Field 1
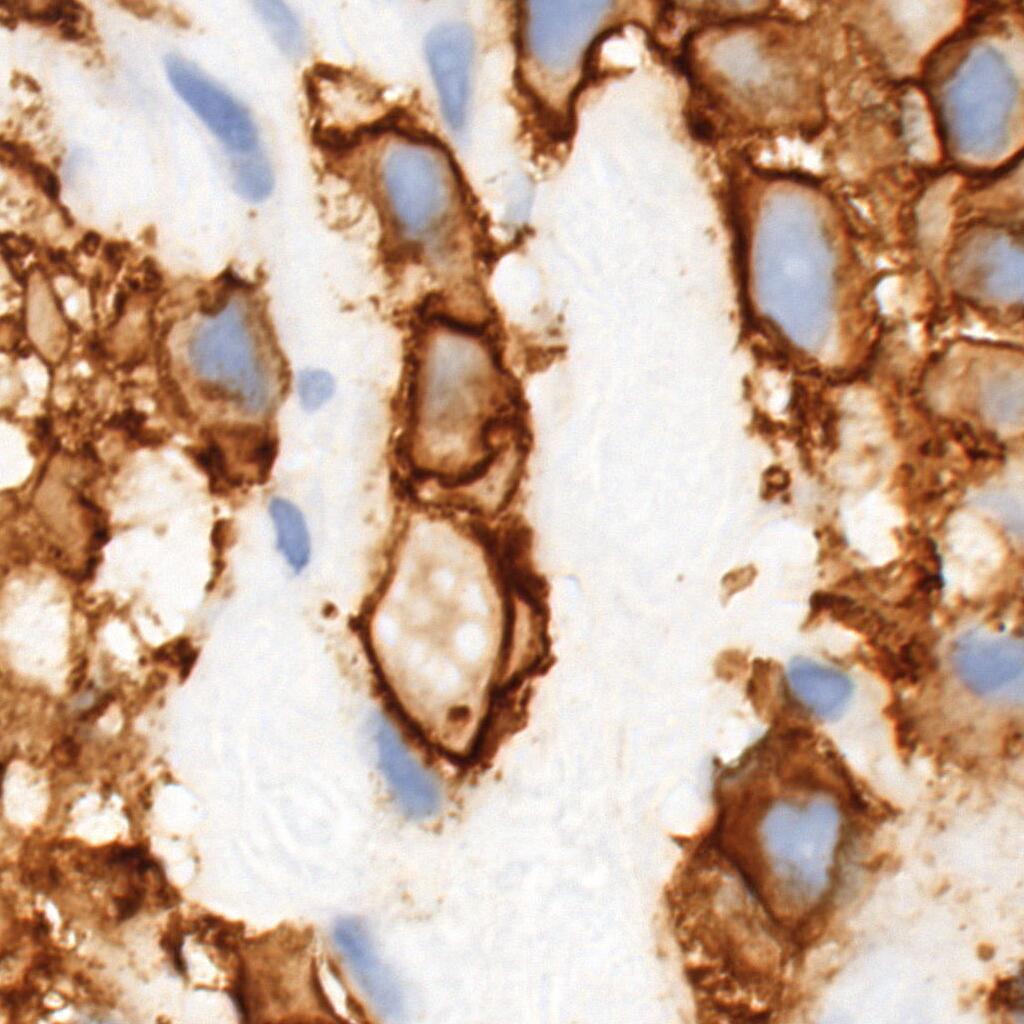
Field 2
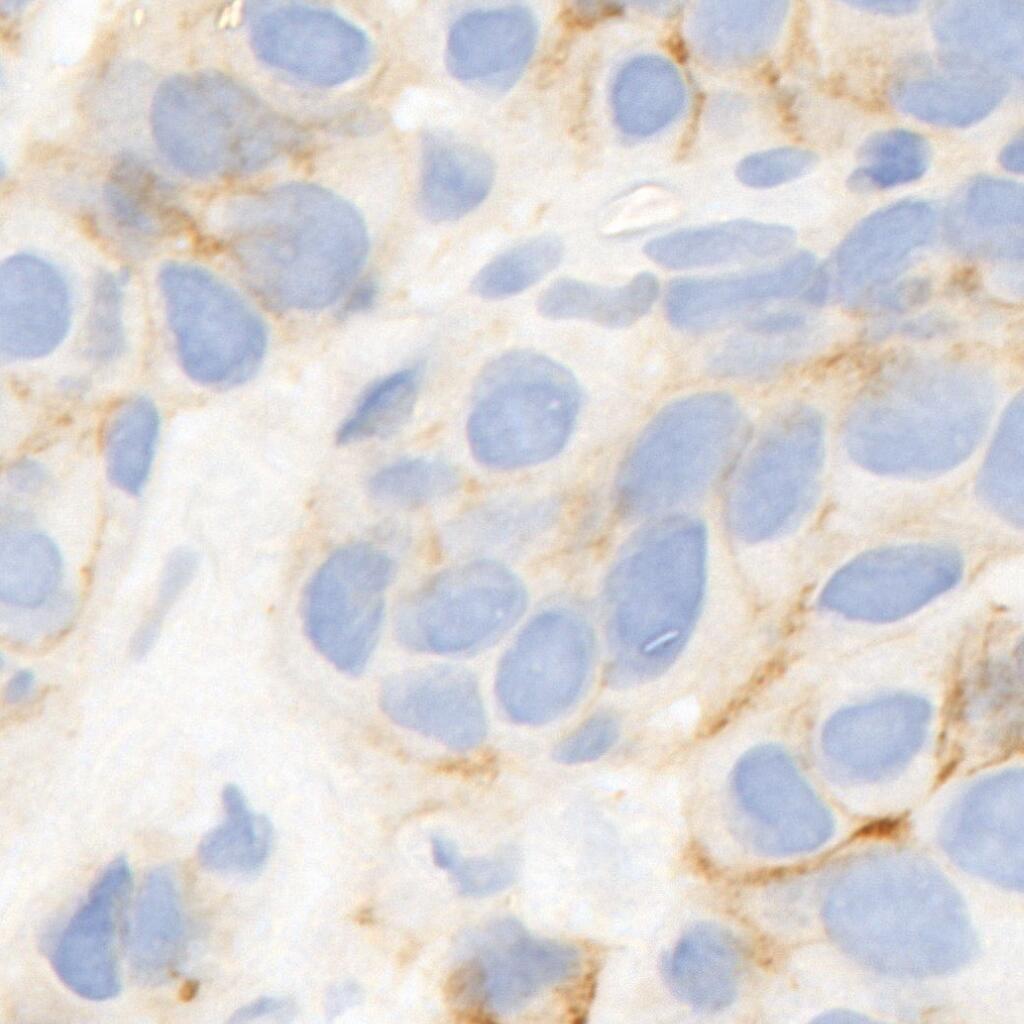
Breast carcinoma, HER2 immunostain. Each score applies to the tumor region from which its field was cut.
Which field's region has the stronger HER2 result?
The region of Field 1 (3+) scores higher than the region of Field 2 (1+).
Field 1: positive.
Field 2: negative.